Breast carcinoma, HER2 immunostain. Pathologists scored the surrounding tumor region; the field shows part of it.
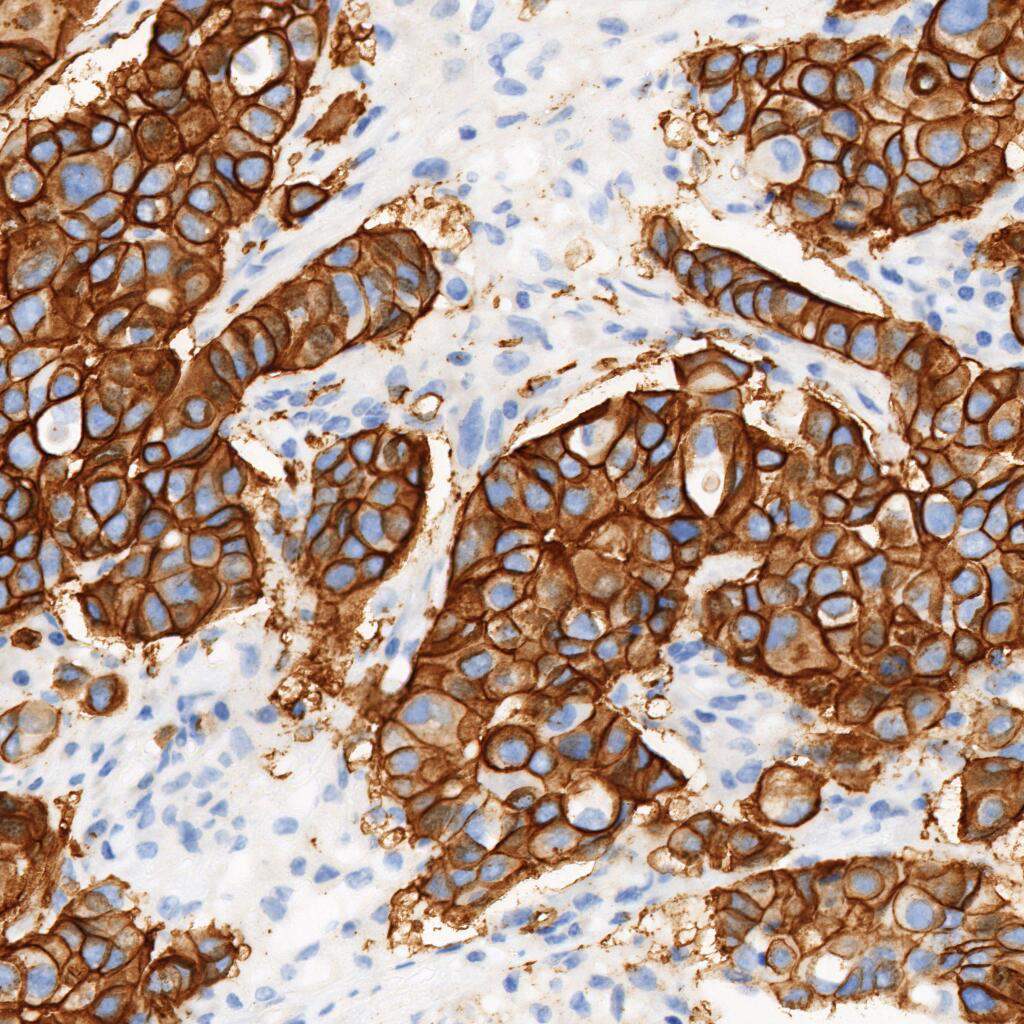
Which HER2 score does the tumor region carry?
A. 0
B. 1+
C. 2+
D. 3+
D. 3+